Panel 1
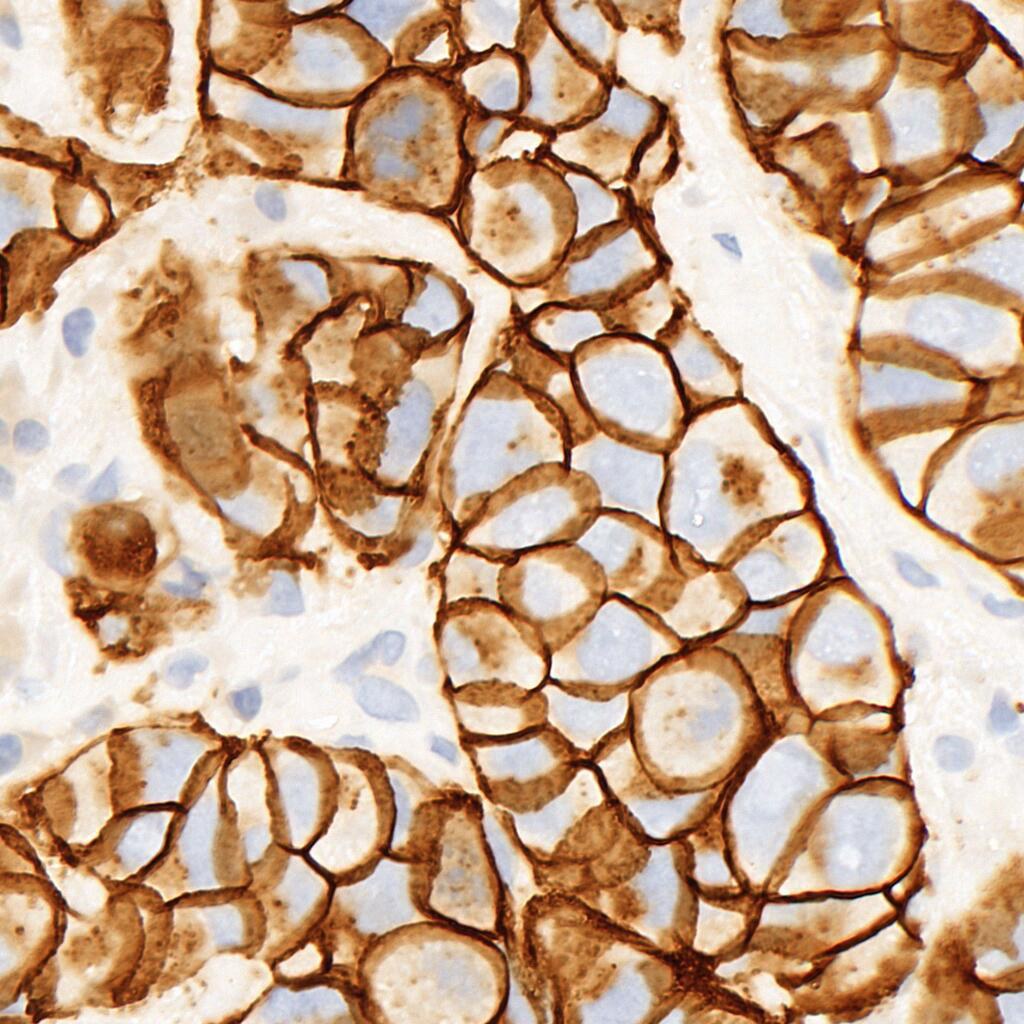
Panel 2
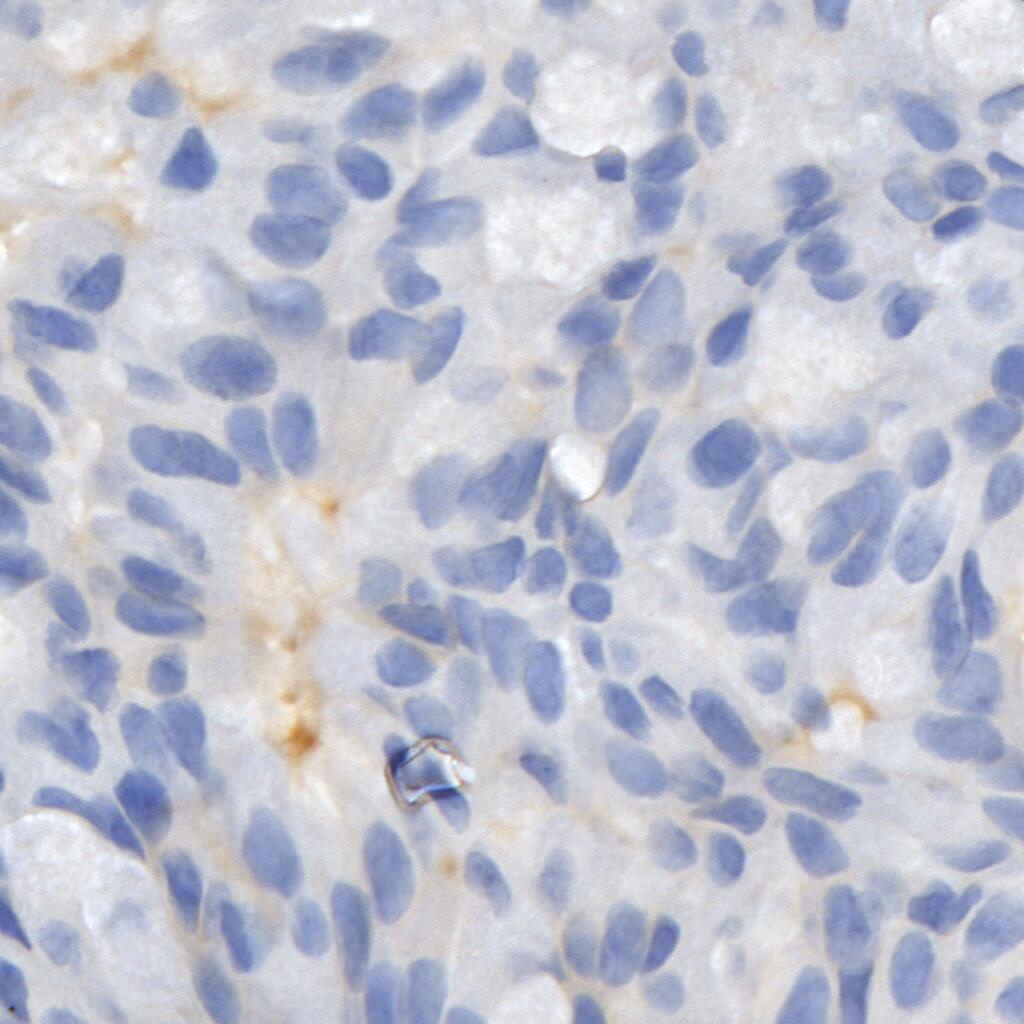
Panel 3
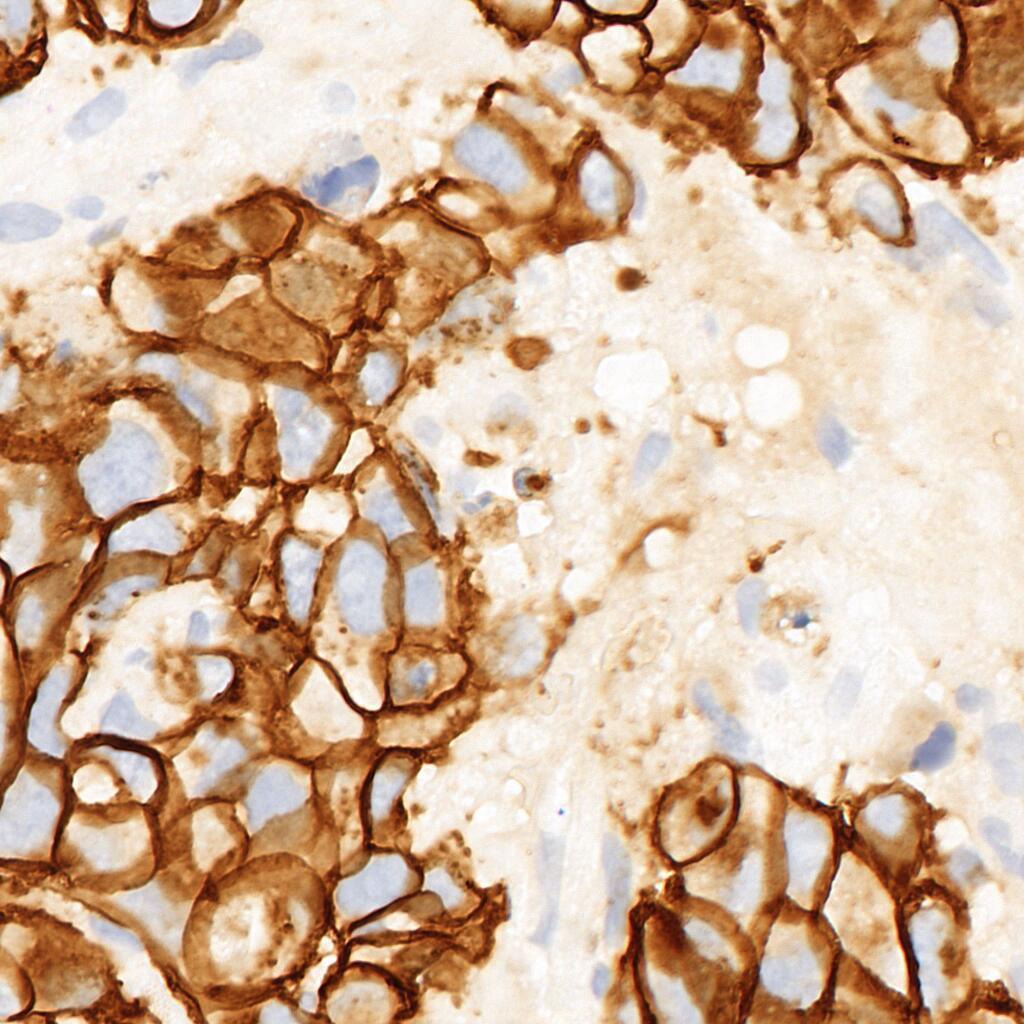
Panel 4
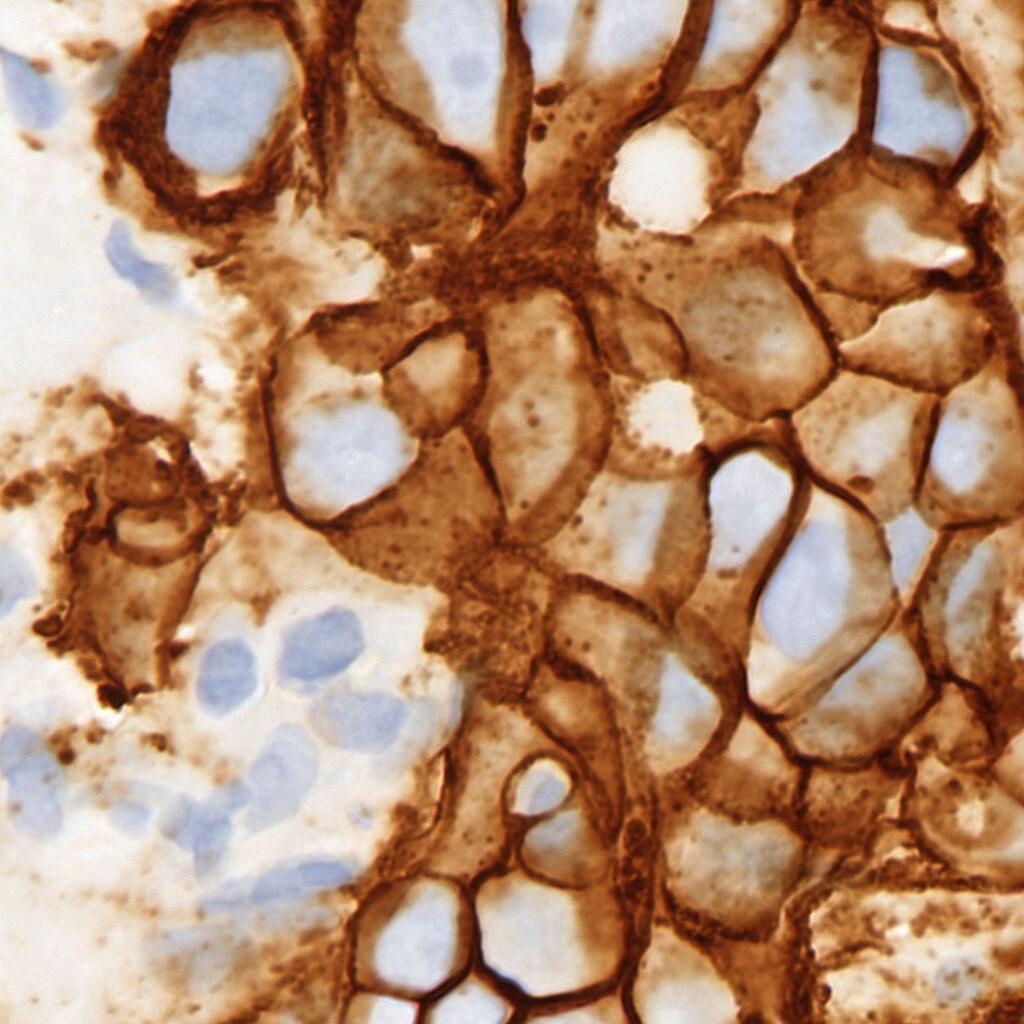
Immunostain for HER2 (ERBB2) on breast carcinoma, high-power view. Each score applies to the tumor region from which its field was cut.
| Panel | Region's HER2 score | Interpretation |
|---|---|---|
| 1 | 3+ | positive |
| 2 | 0 | negative |
| 3 | 3+ | positive |
| 4 | 3+ | positive |